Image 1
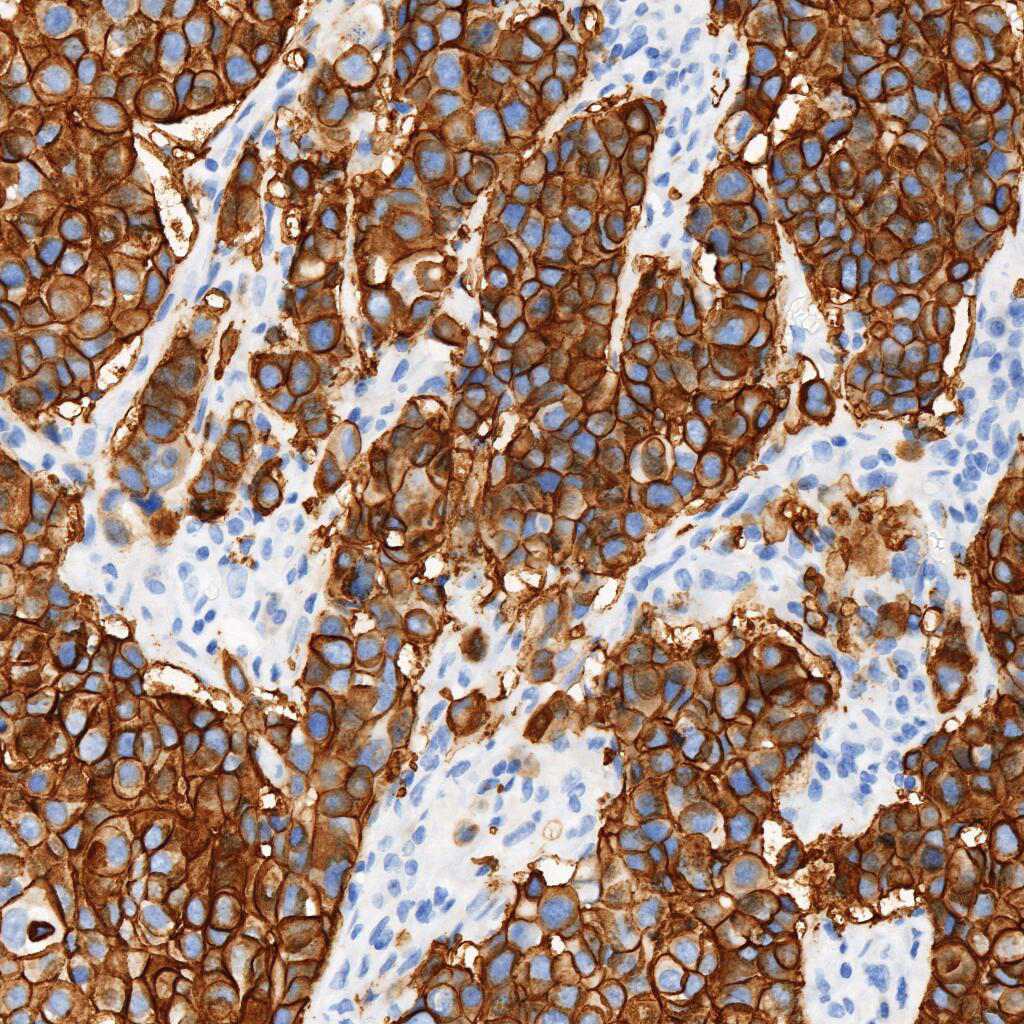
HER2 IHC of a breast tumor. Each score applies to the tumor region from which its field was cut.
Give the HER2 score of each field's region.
Region's HER2 IHC score: 3+ (positive).
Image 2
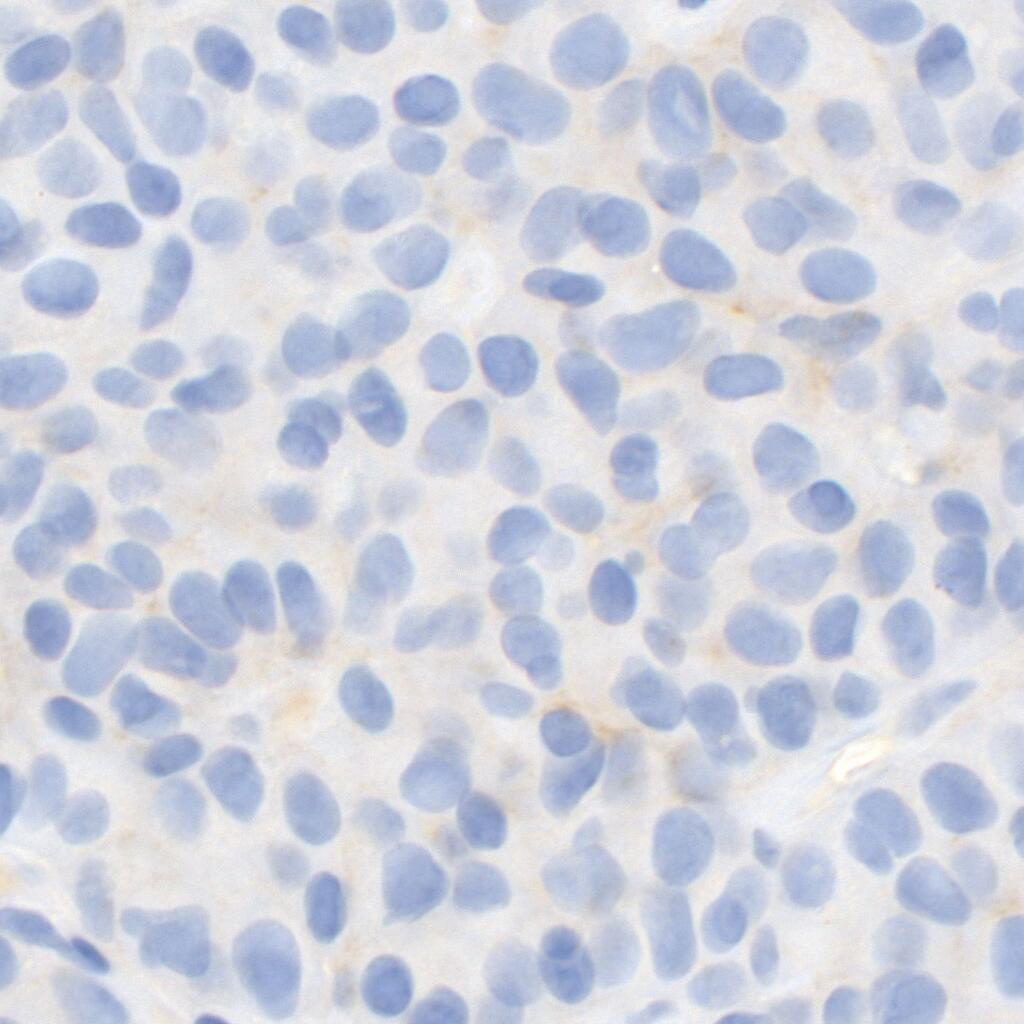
IHC score of the tumor region: 0, negative.
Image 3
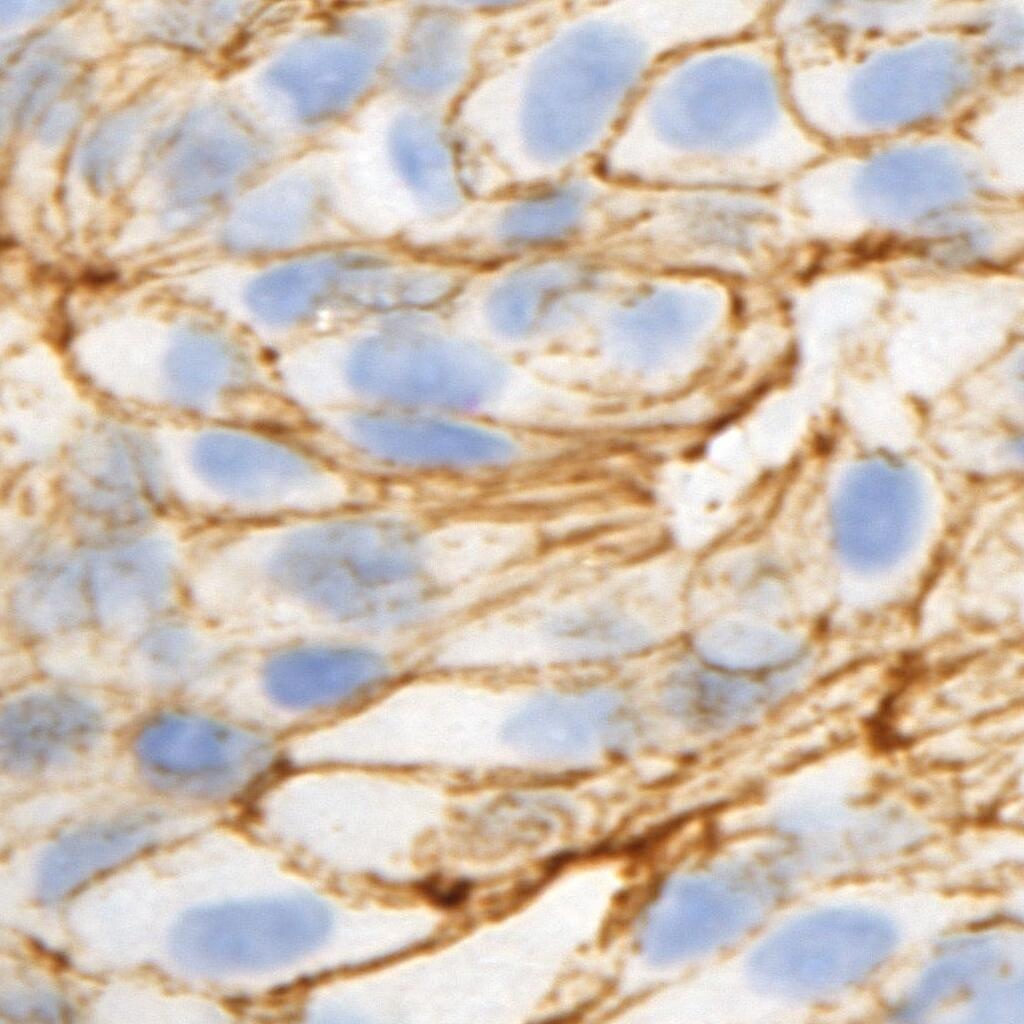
The region scores 2+, which is equivocal.